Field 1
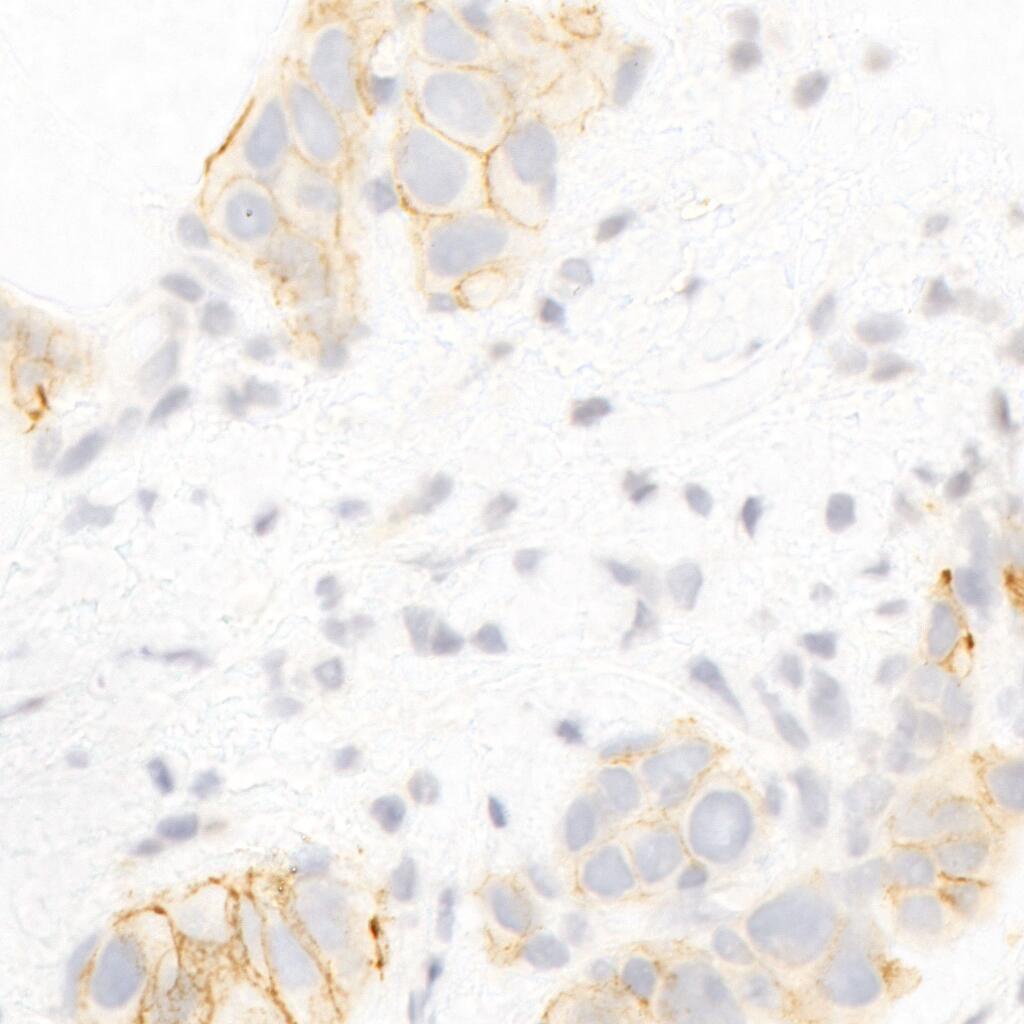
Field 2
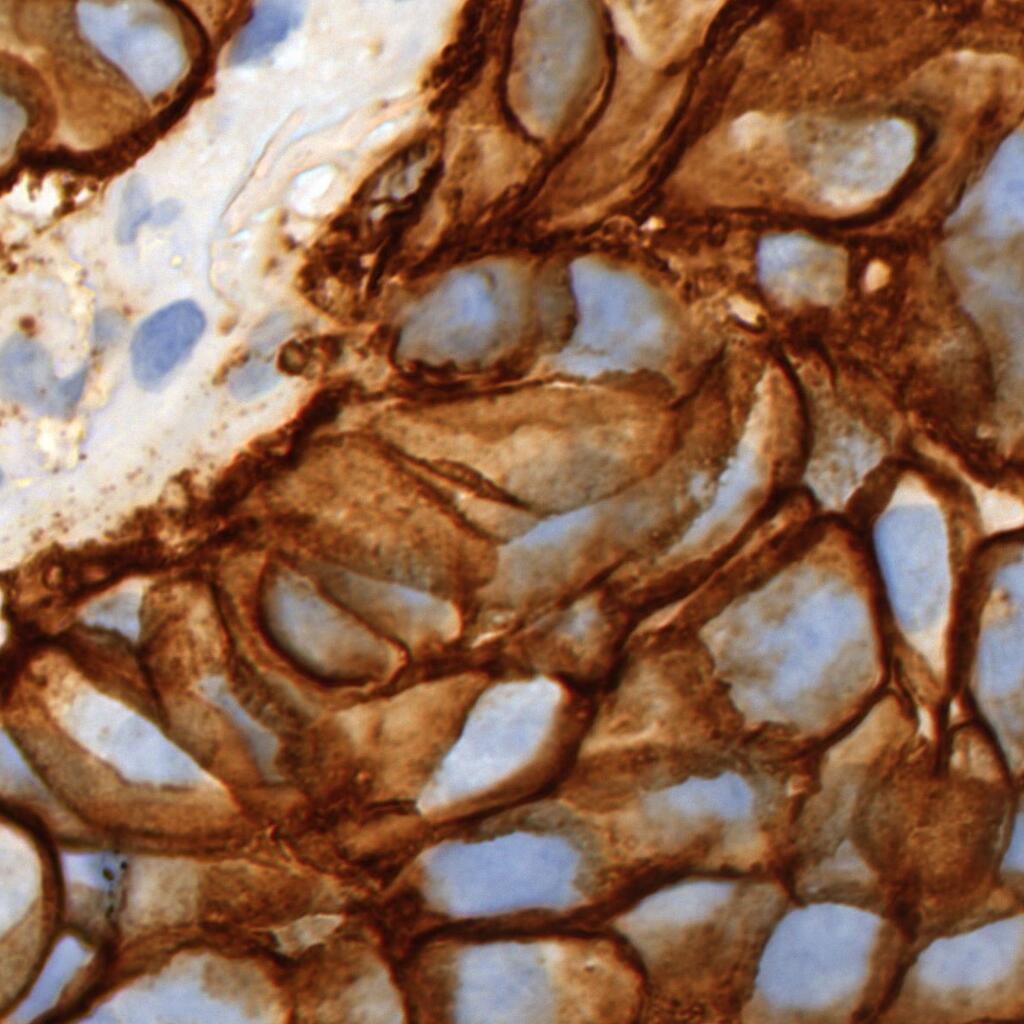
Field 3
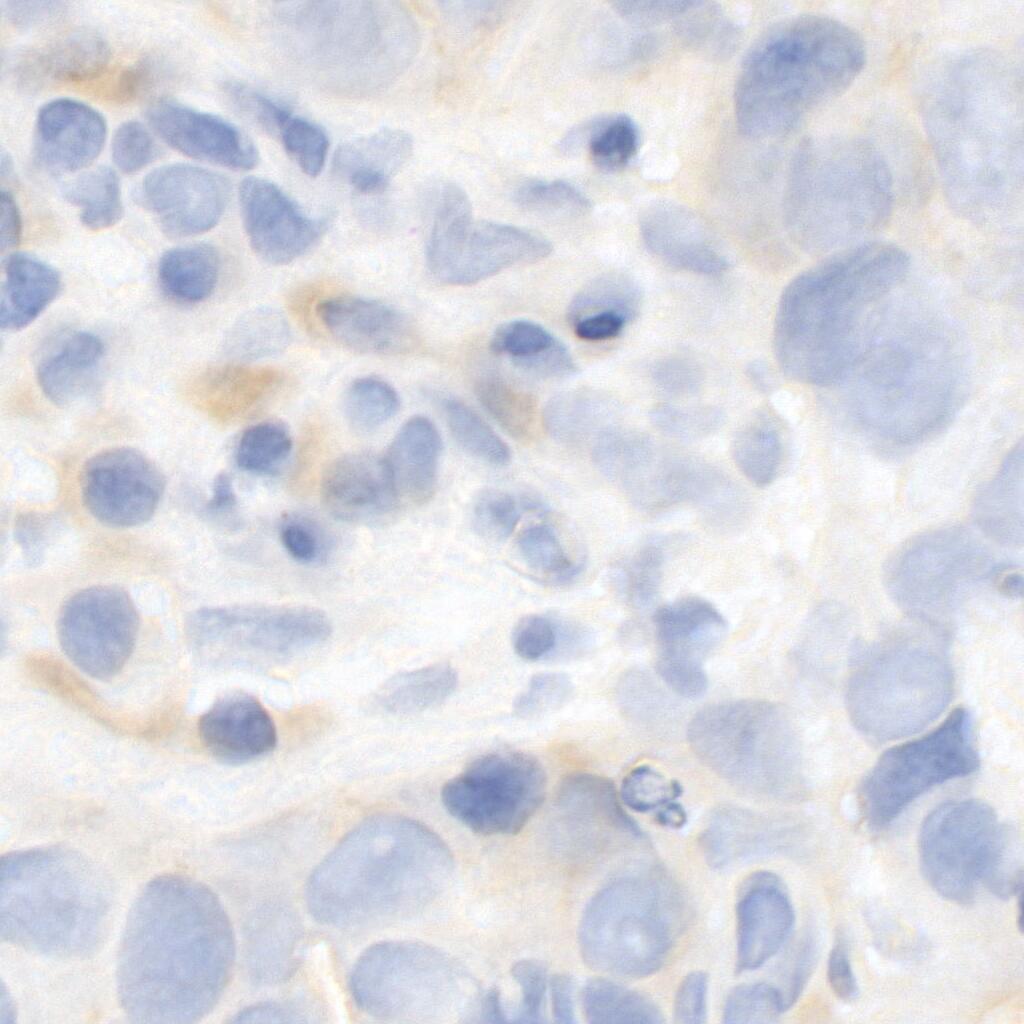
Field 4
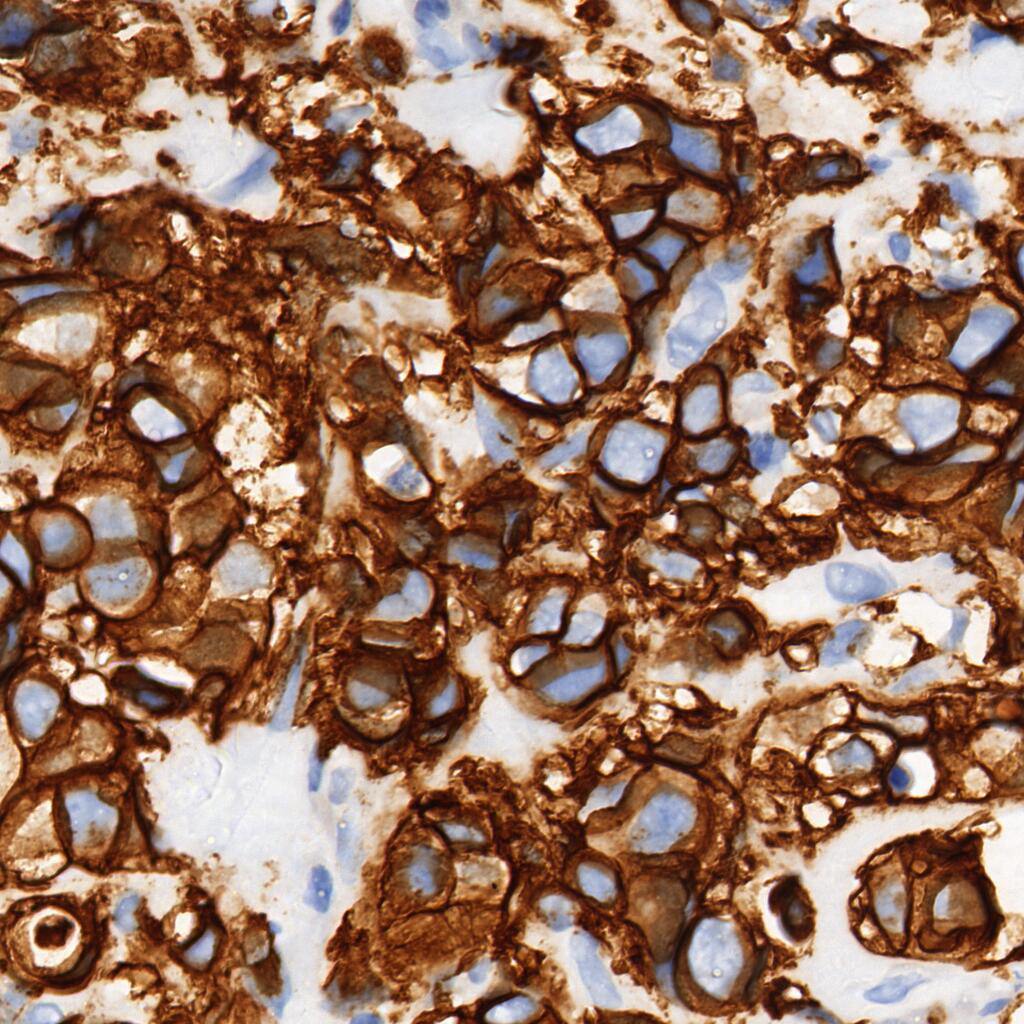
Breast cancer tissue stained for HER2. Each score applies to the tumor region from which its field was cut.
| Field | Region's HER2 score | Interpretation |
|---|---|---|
| 1 | 1+ | negative |
| 2 | 3+ | positive |
| 3 | 0 | negative |
| 4 | 3+ | positive |